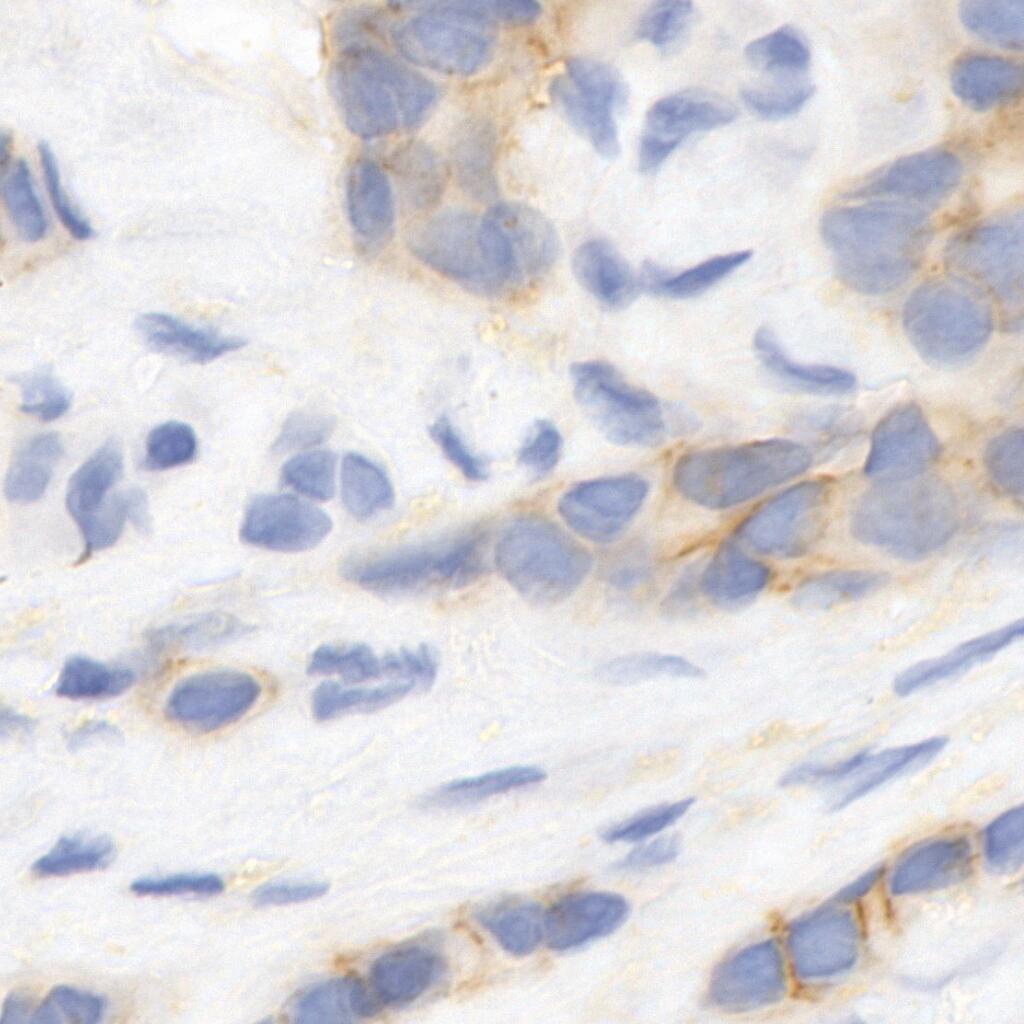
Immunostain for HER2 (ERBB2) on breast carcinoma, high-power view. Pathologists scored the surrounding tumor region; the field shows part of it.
HER2 score of the region: 1+
Interpretation: negative